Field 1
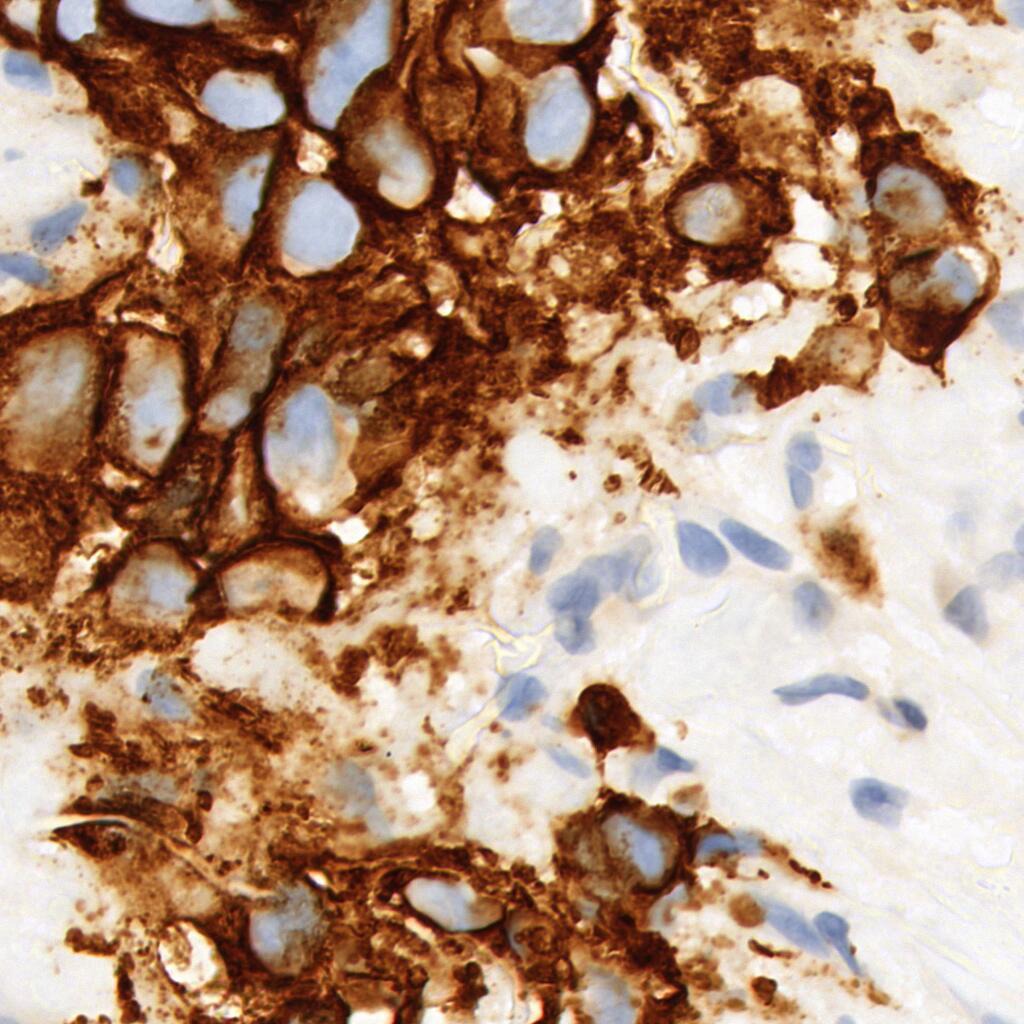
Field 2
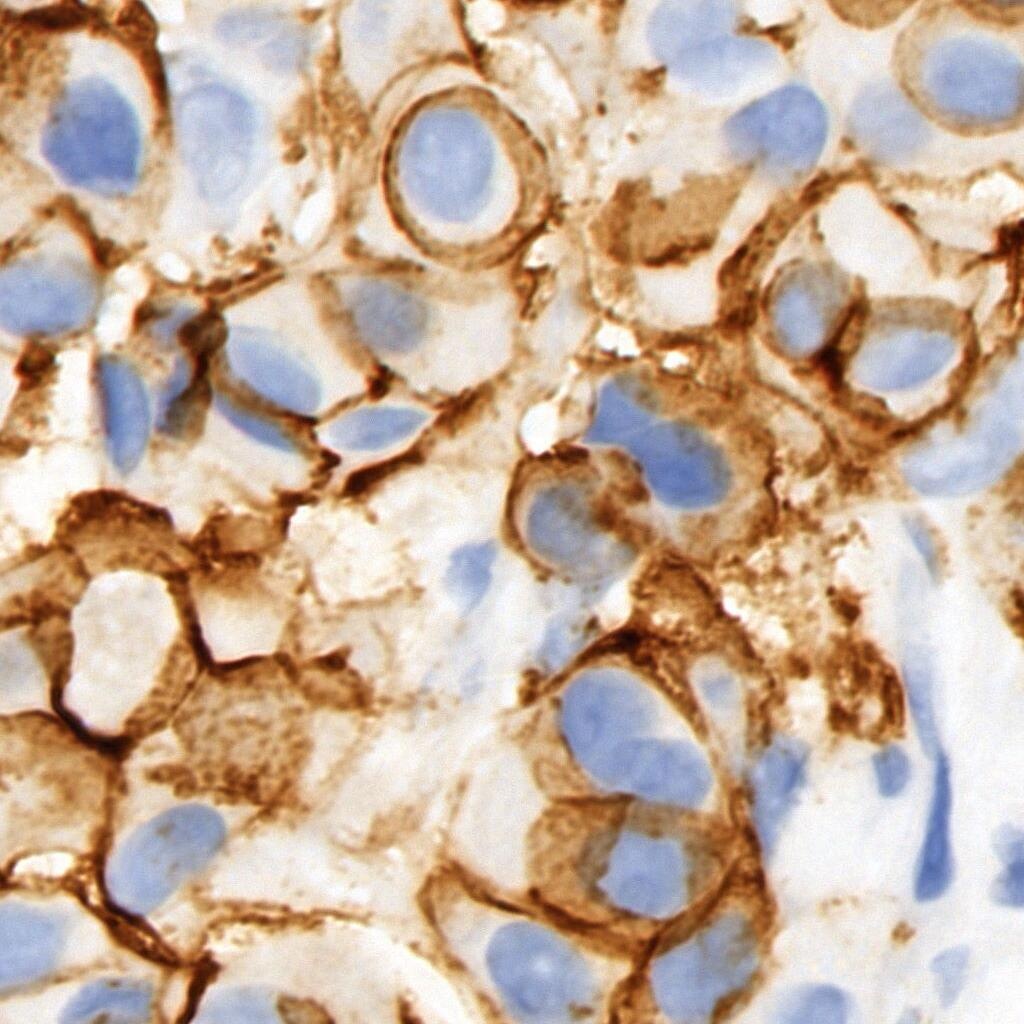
Breast carcinoma, HER2 immunostain.
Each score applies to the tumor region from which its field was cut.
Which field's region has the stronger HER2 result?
The region of Field 1 (3+) scores higher than the region of Field 2 (2+).
Field 1: positive.
Field 2: equivocal.